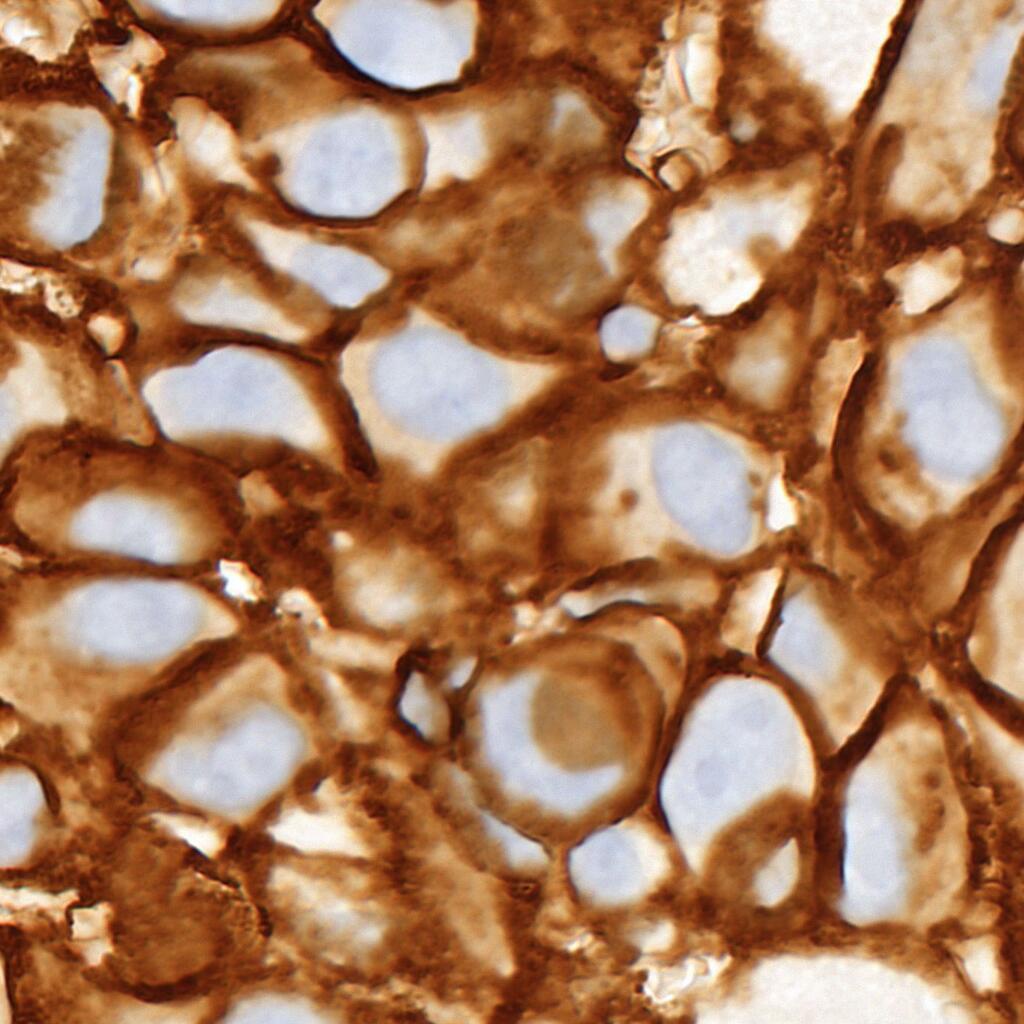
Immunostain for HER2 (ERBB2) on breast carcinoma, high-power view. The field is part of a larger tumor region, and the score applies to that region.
{"region_her2_score": "3+", "interpretation": "positive"}